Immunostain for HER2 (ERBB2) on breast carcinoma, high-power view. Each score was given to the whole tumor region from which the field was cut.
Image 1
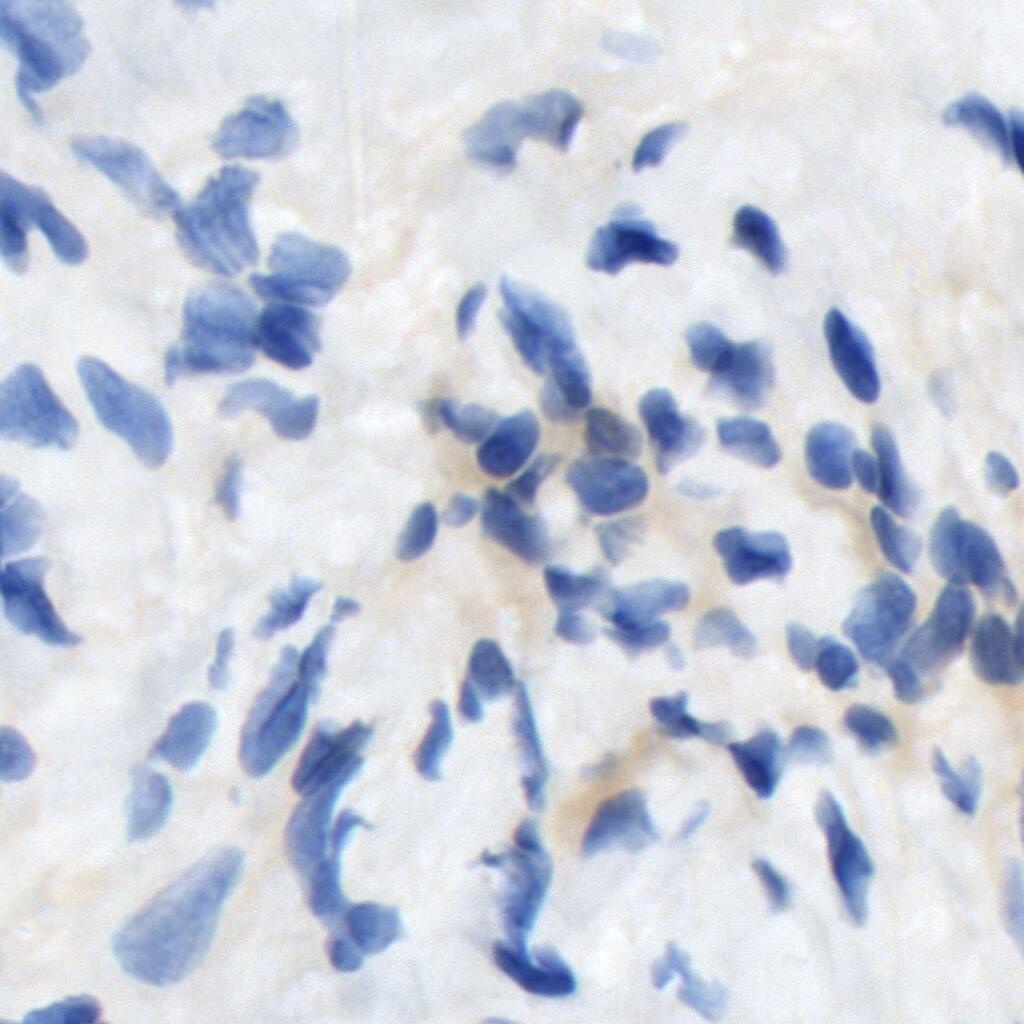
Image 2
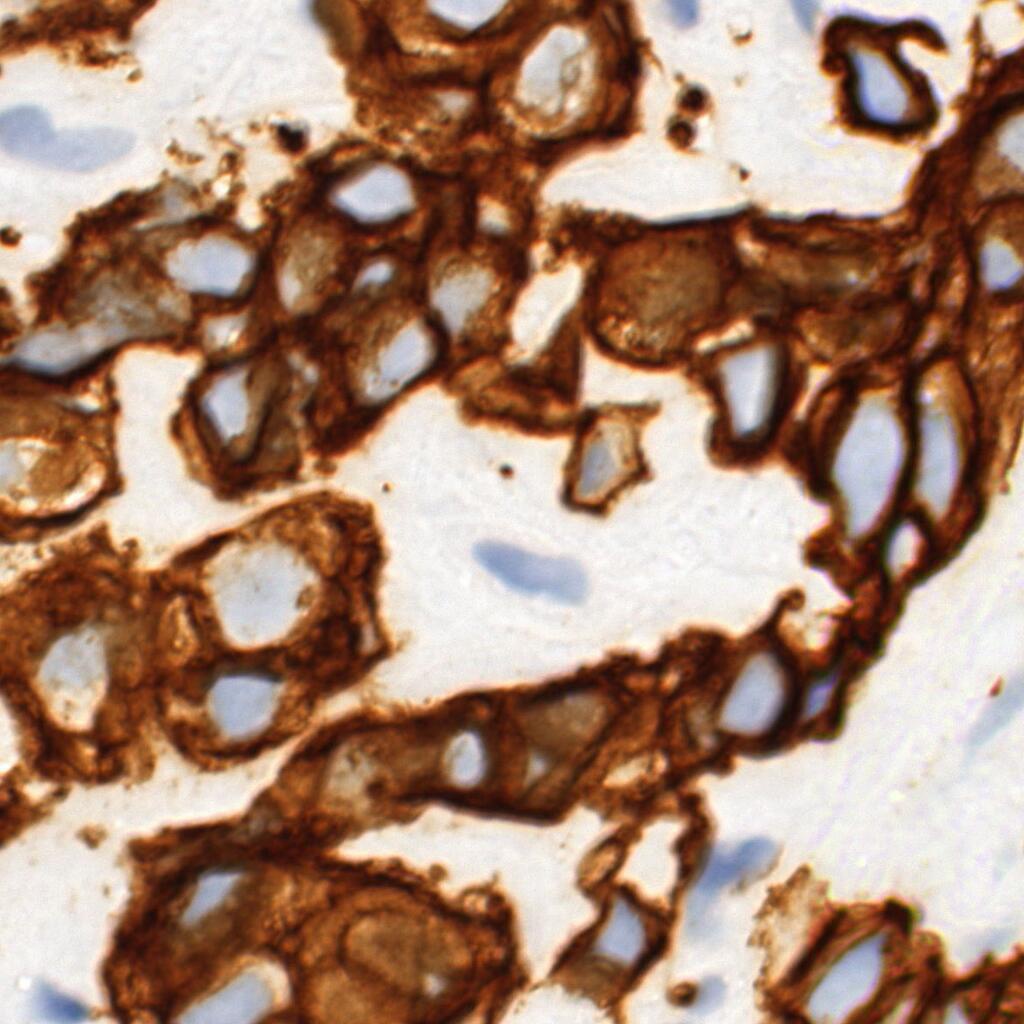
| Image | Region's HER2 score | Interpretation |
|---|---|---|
| 1 | 0 | negative |
| 2 | 3+ | positive |